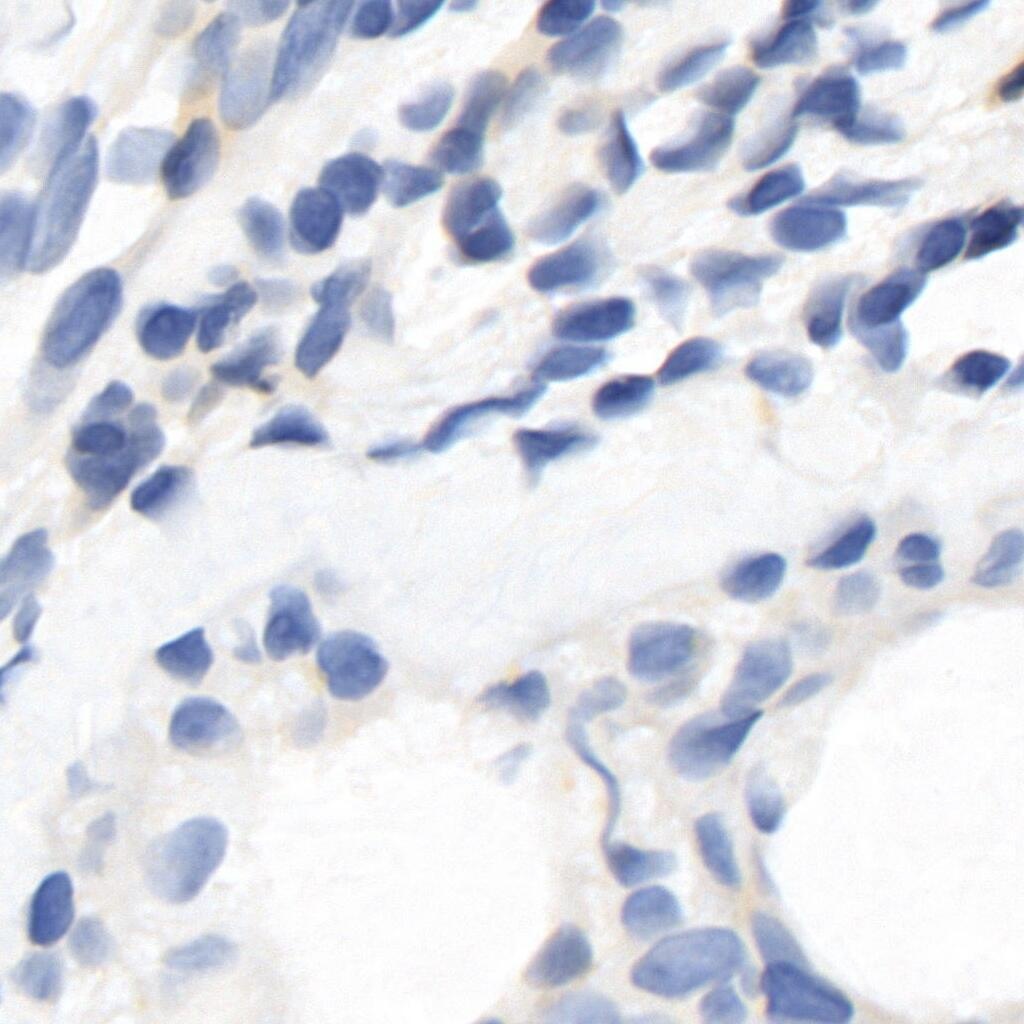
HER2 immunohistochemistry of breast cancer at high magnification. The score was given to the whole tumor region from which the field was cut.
HER2 score of the region: 0
Interpretation: negative